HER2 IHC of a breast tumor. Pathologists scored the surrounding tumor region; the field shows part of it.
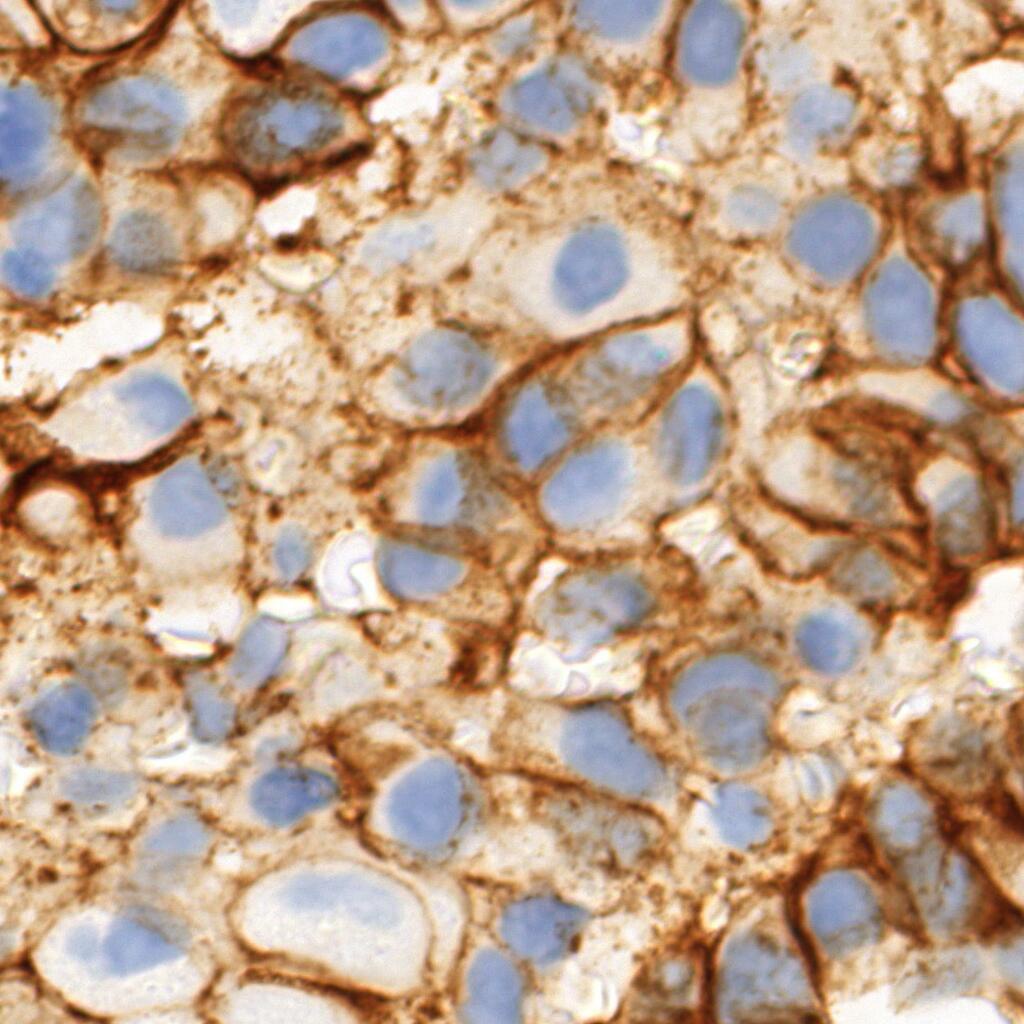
The region scores 3+, a score defined as intense, complete circumferential membrane staining in over 10% of tumor cells. The result is positive.